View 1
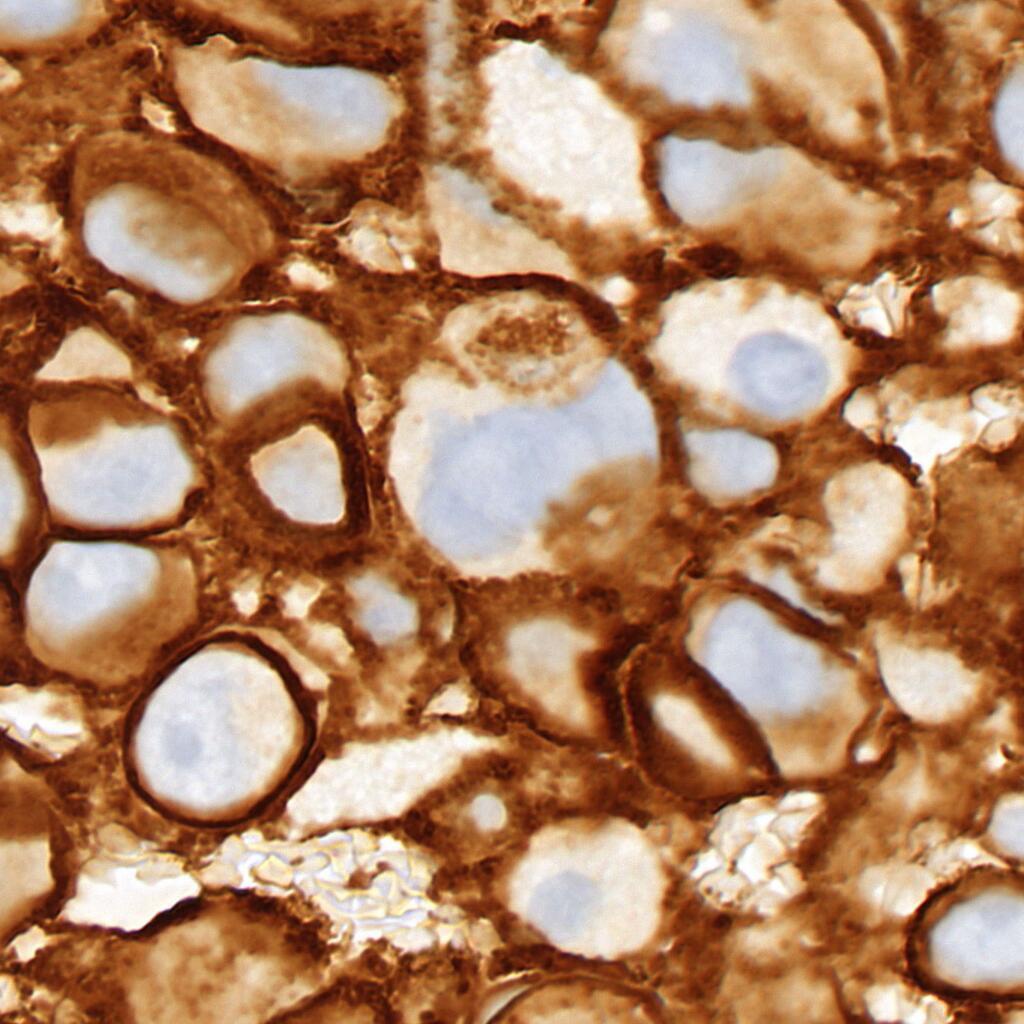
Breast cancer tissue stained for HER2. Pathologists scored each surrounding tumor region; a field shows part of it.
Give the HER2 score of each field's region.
The region scores 3+, a score defined as intense, complete circumferential membrane staining in over 10% of tumor cells. The result is positive. A patient's HER2 score is read over the whole tumor, not one field.
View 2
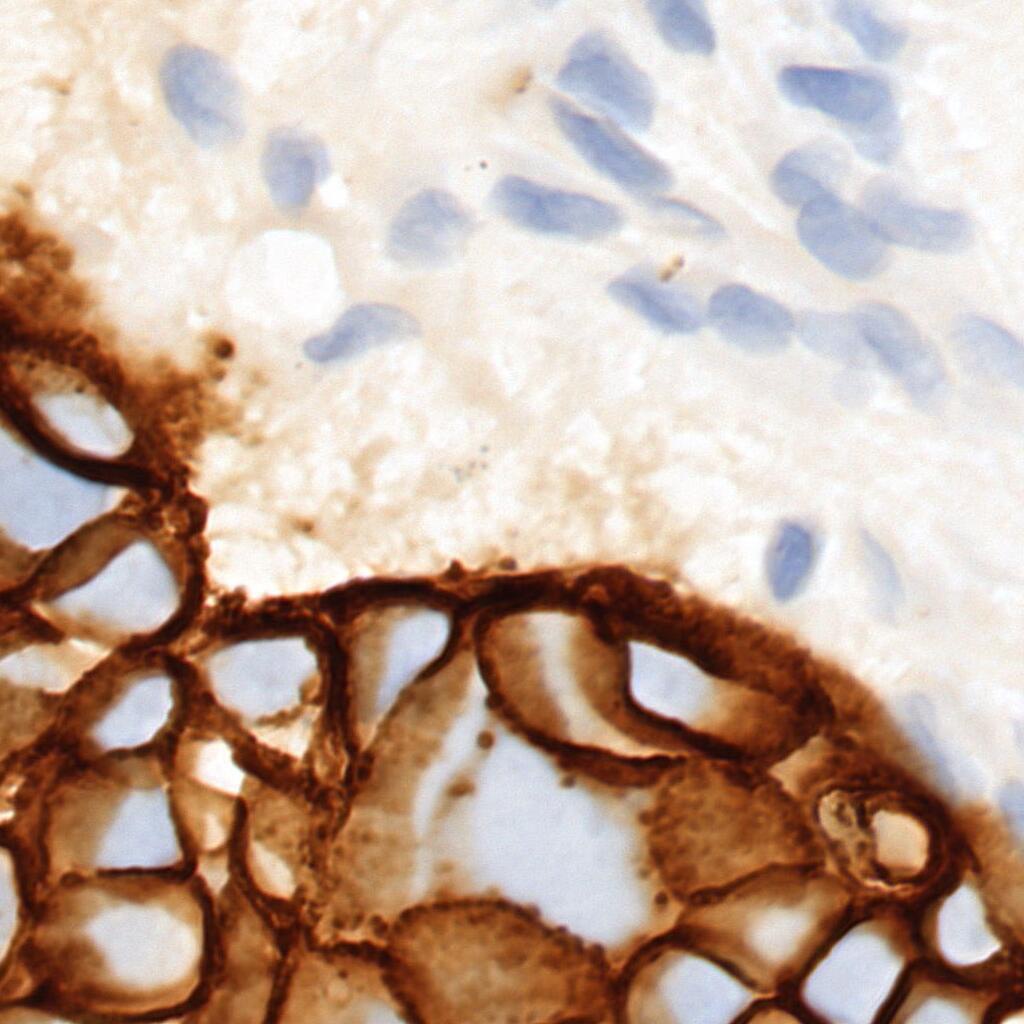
The region is positive for HER2 by immunohistochemistry (score 3+).
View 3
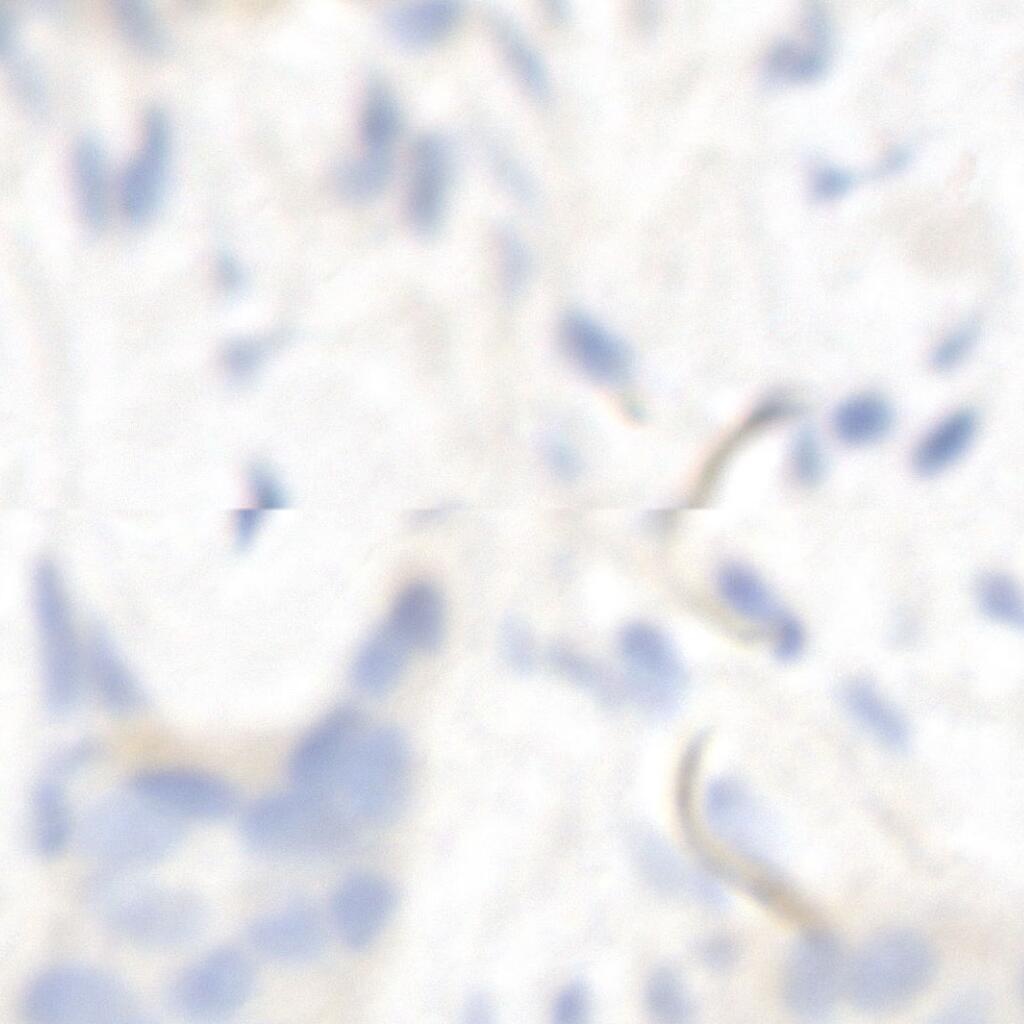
Region's HER2 IHC score: 0 (negative).